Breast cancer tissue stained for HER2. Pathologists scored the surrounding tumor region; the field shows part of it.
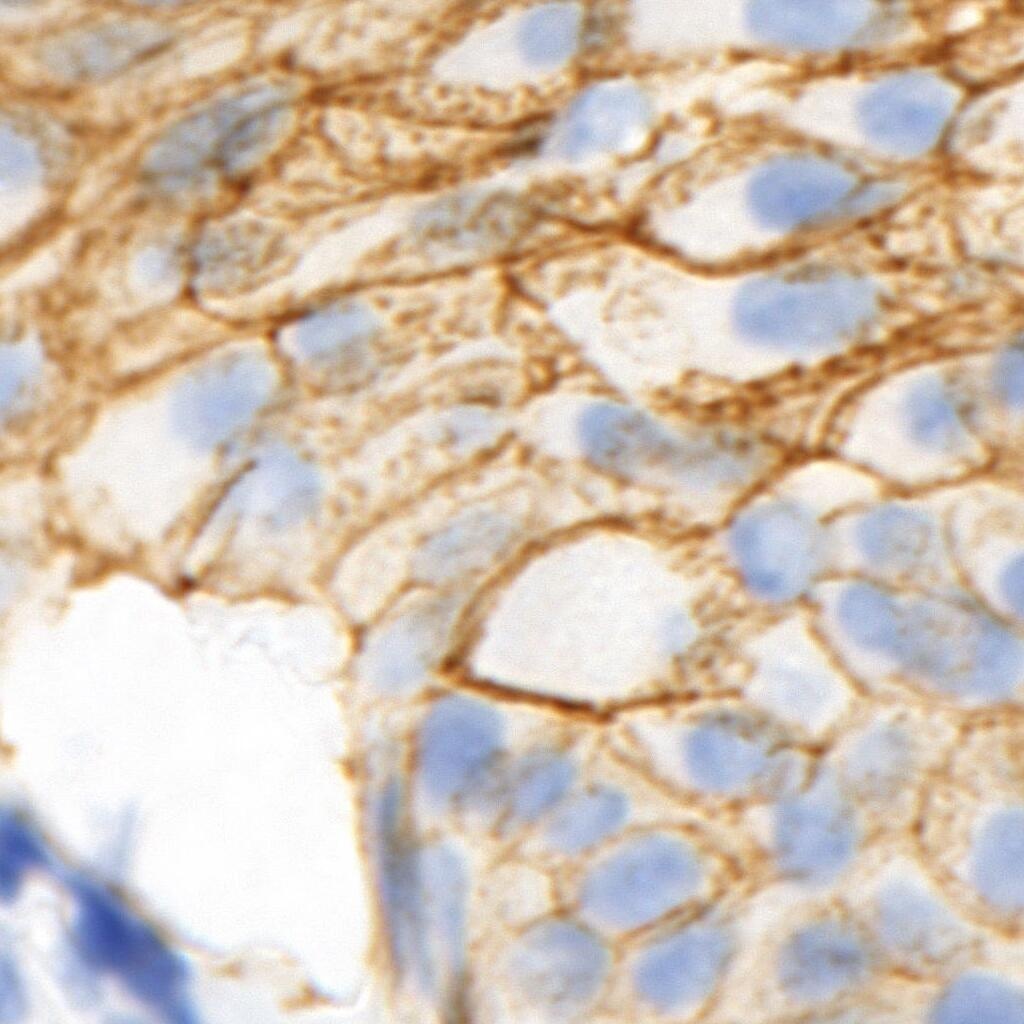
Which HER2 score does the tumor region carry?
The region scores 2+, which is equivocal.